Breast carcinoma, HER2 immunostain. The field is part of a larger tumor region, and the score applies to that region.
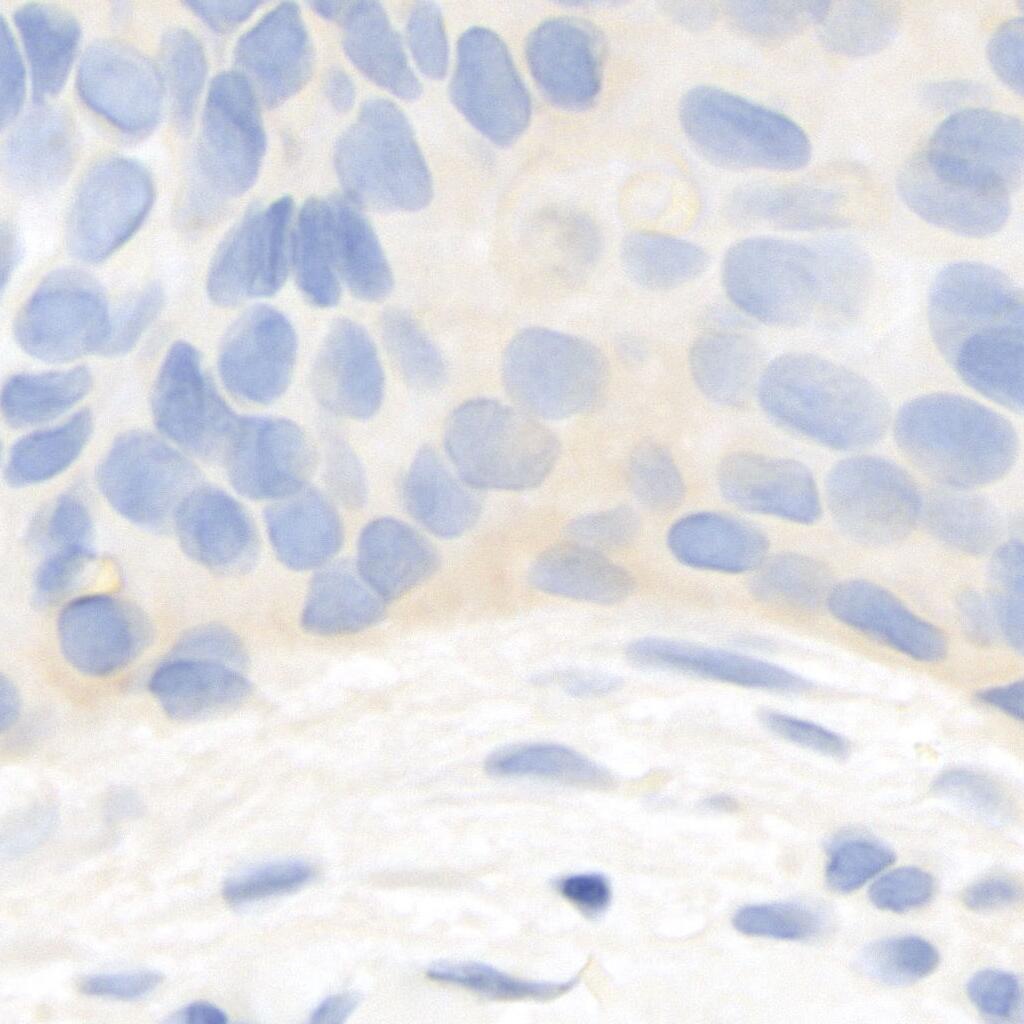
IHC score of the tumor region: 0, negative.